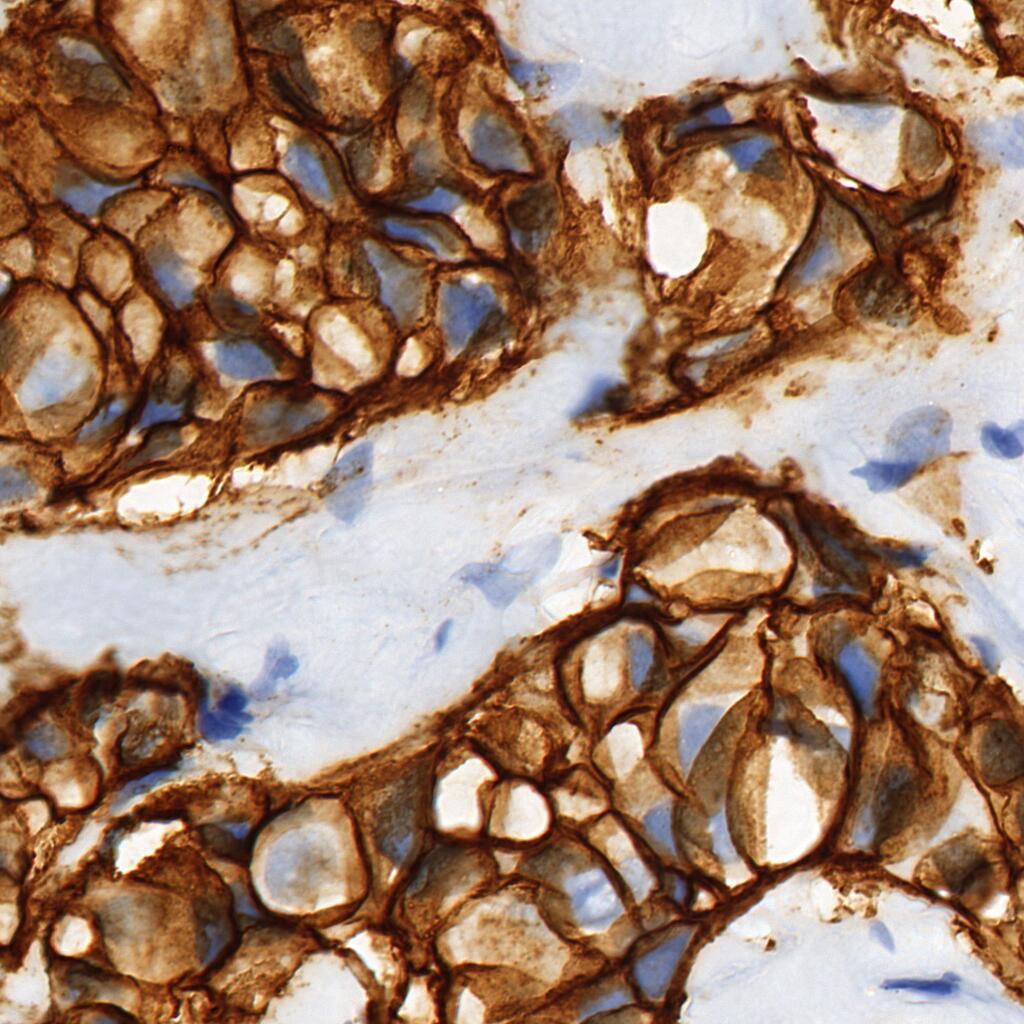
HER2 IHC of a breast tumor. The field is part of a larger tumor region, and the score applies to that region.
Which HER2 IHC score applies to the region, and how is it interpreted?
HER2 score of the region: 3+, positive. This score means strong, complete circumferential membrane staining in more than 10% of tumor cells.